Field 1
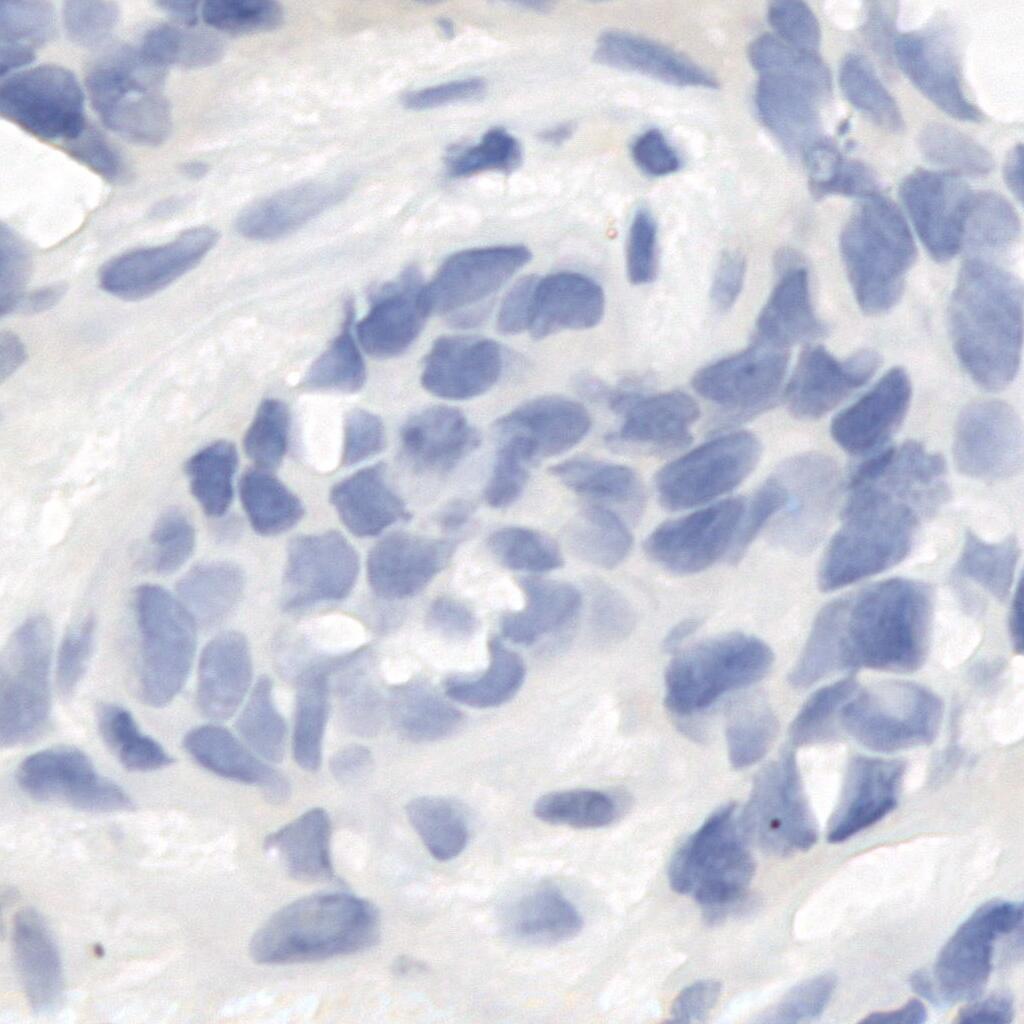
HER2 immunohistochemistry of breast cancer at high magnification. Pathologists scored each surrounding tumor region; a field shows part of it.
{"region_her2_score": "0", "interpretation": "negative"}
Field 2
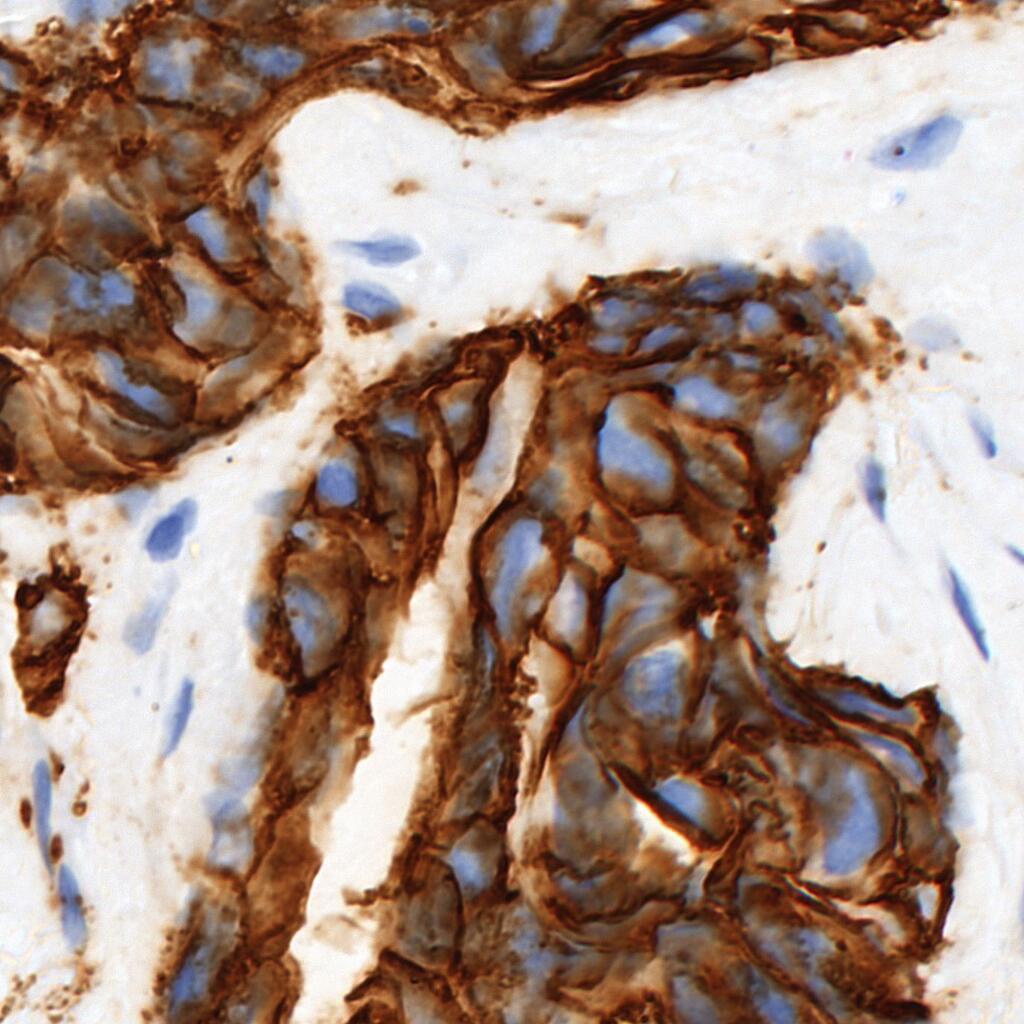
{"region_her2_ihc_score": "3+", "interpretation": "positive"}
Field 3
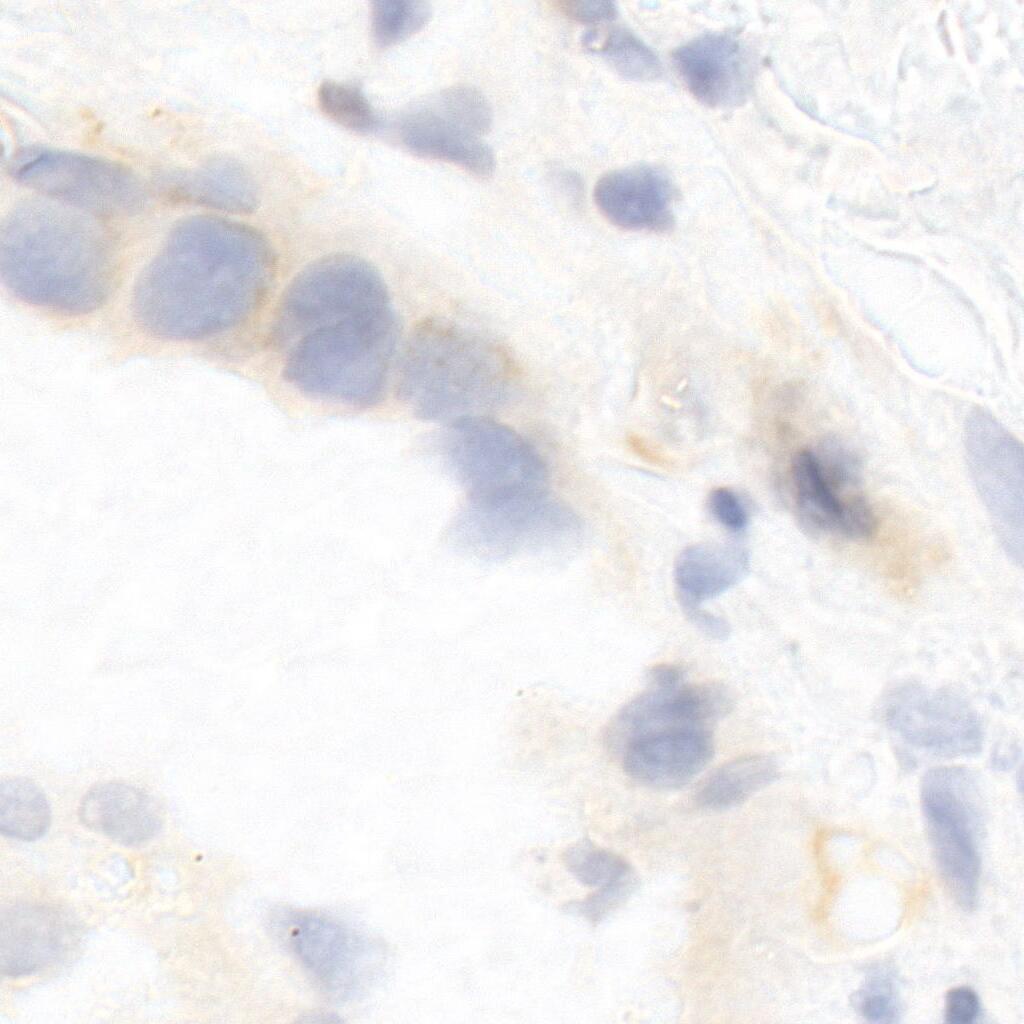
{"region_her2_ihc_score": "0", "interpretation": "negative"}